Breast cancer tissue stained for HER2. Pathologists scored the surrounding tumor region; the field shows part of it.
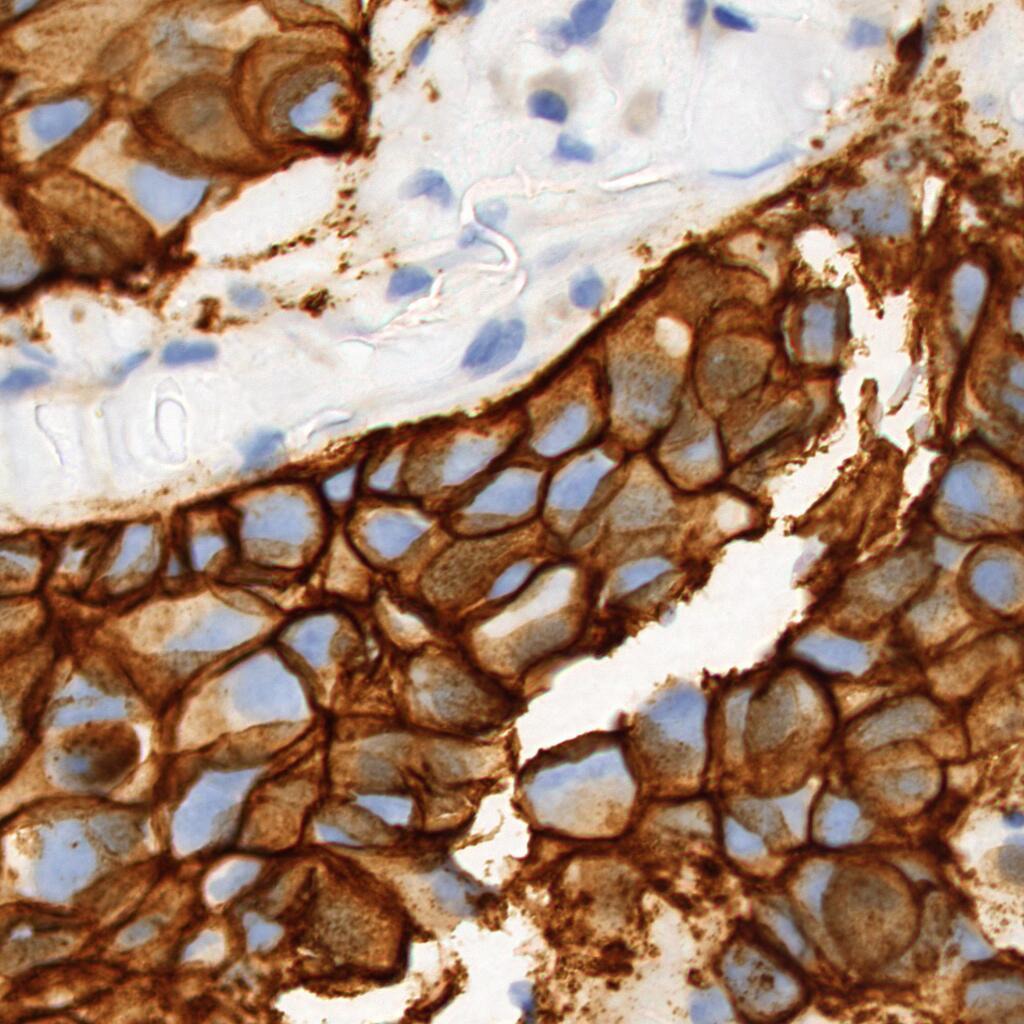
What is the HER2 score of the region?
Region's HER2 IHC score: 3+ (positive).